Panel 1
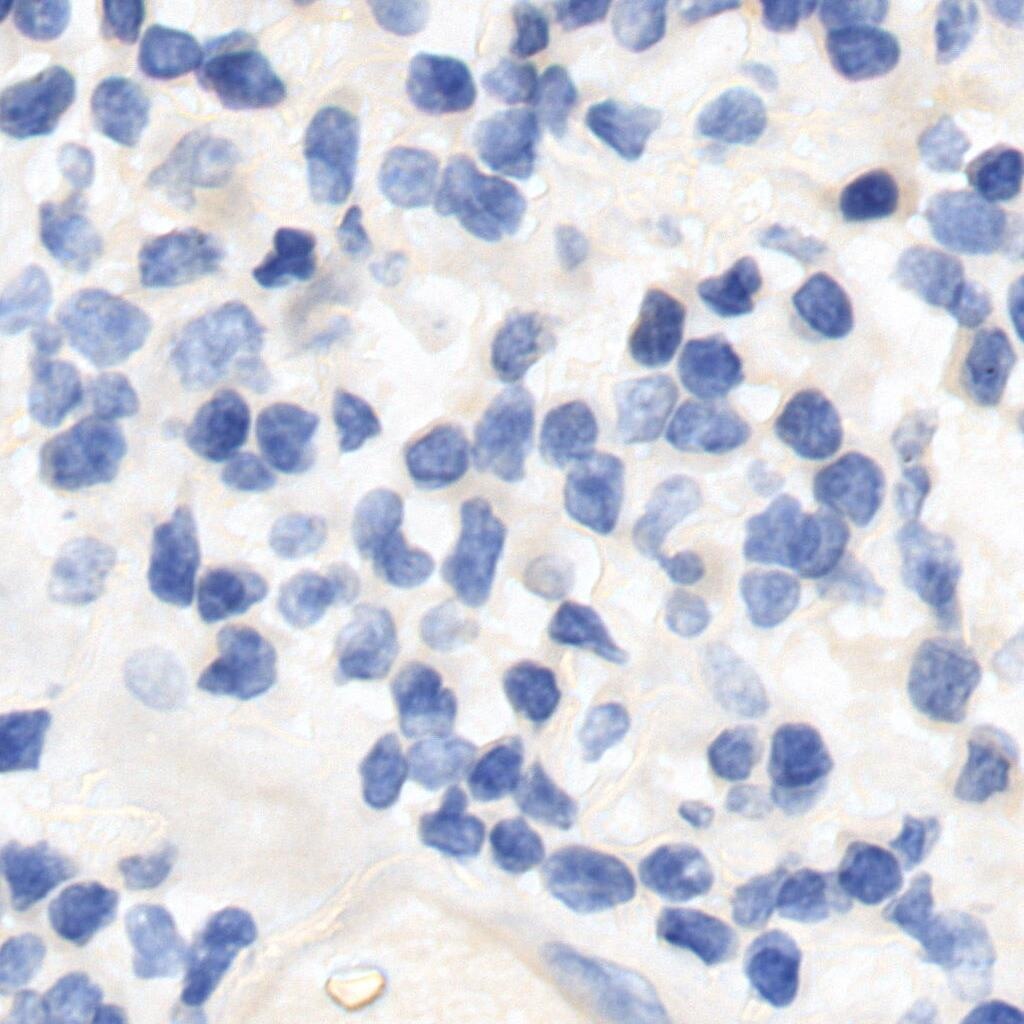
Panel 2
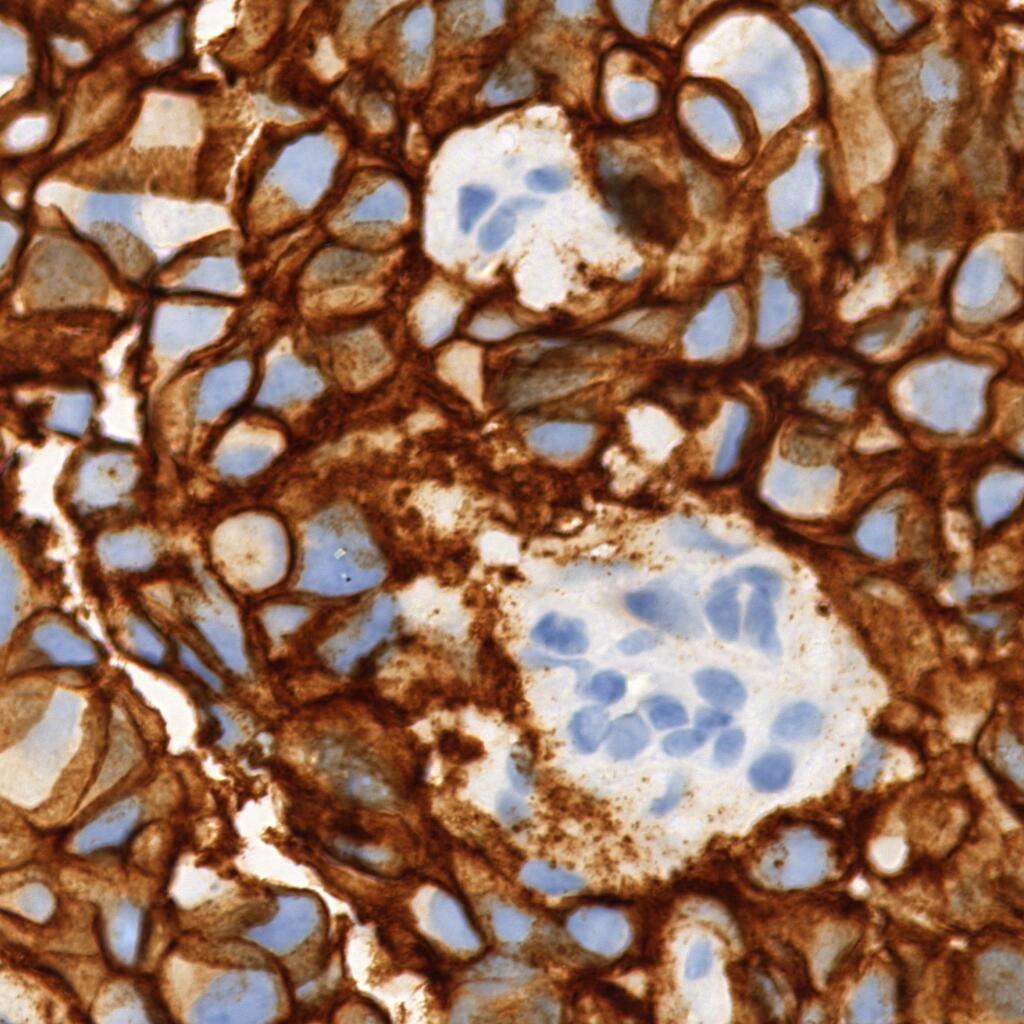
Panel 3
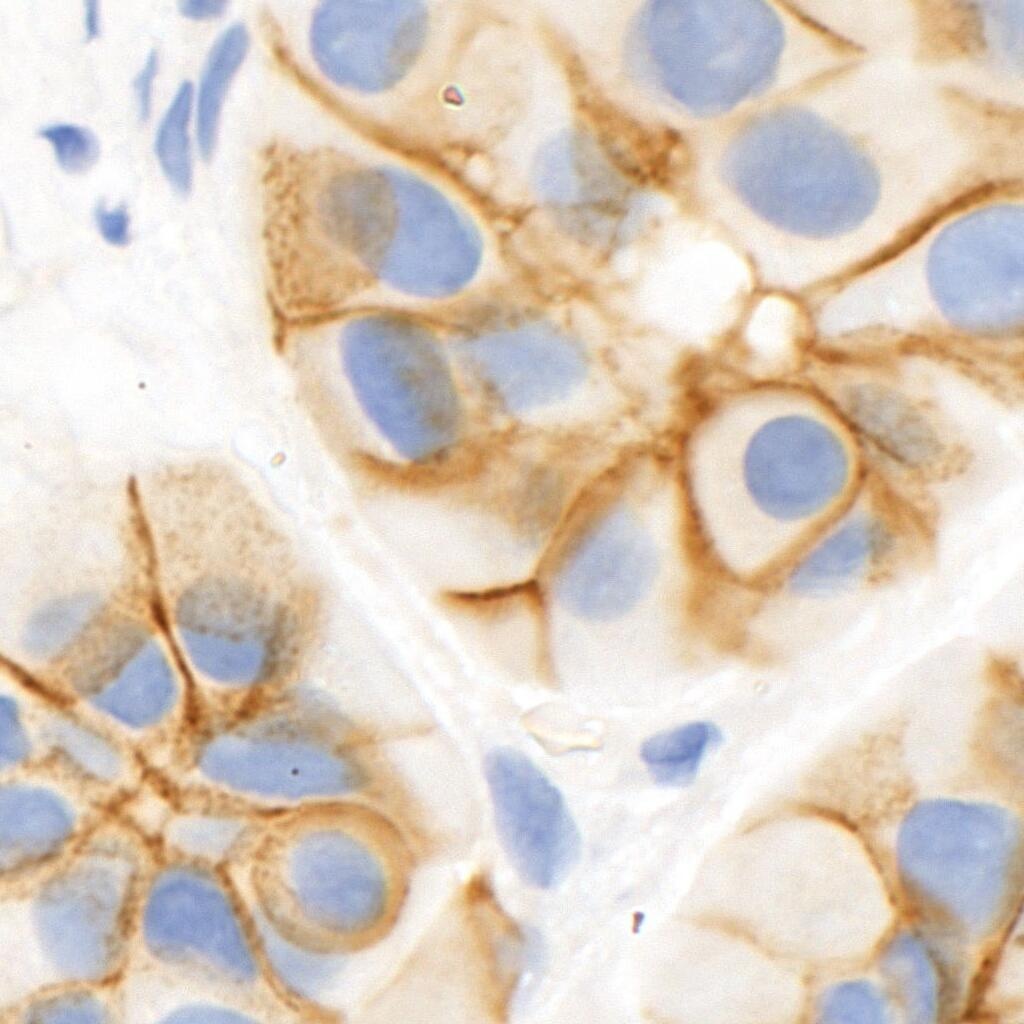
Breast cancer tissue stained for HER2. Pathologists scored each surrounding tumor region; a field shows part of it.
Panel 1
{"region_her2_ihc_score": "0", "interpretation": "negative"}
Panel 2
{"region_her2_score": "3+", "interpretation": "positive"}
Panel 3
{"region_her2_score": "2+", "interpretation": "equivocal"}